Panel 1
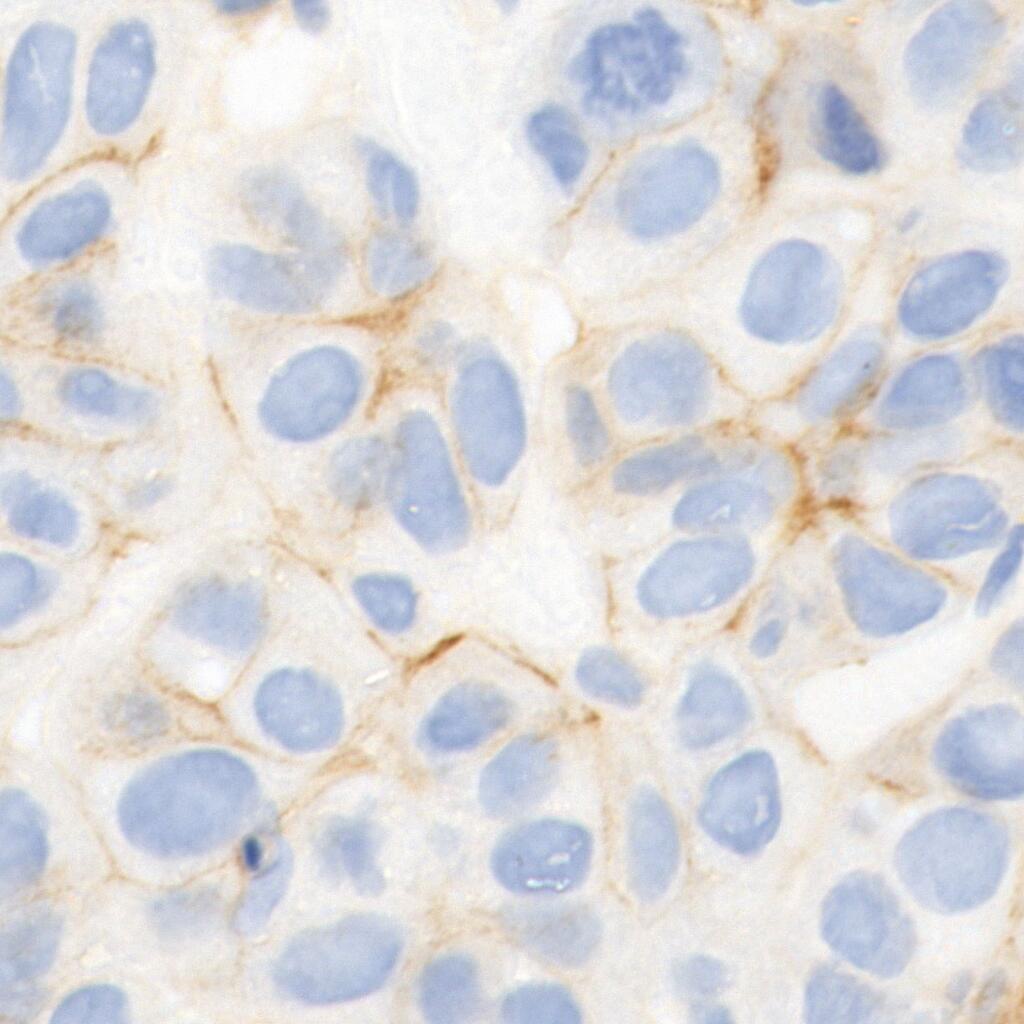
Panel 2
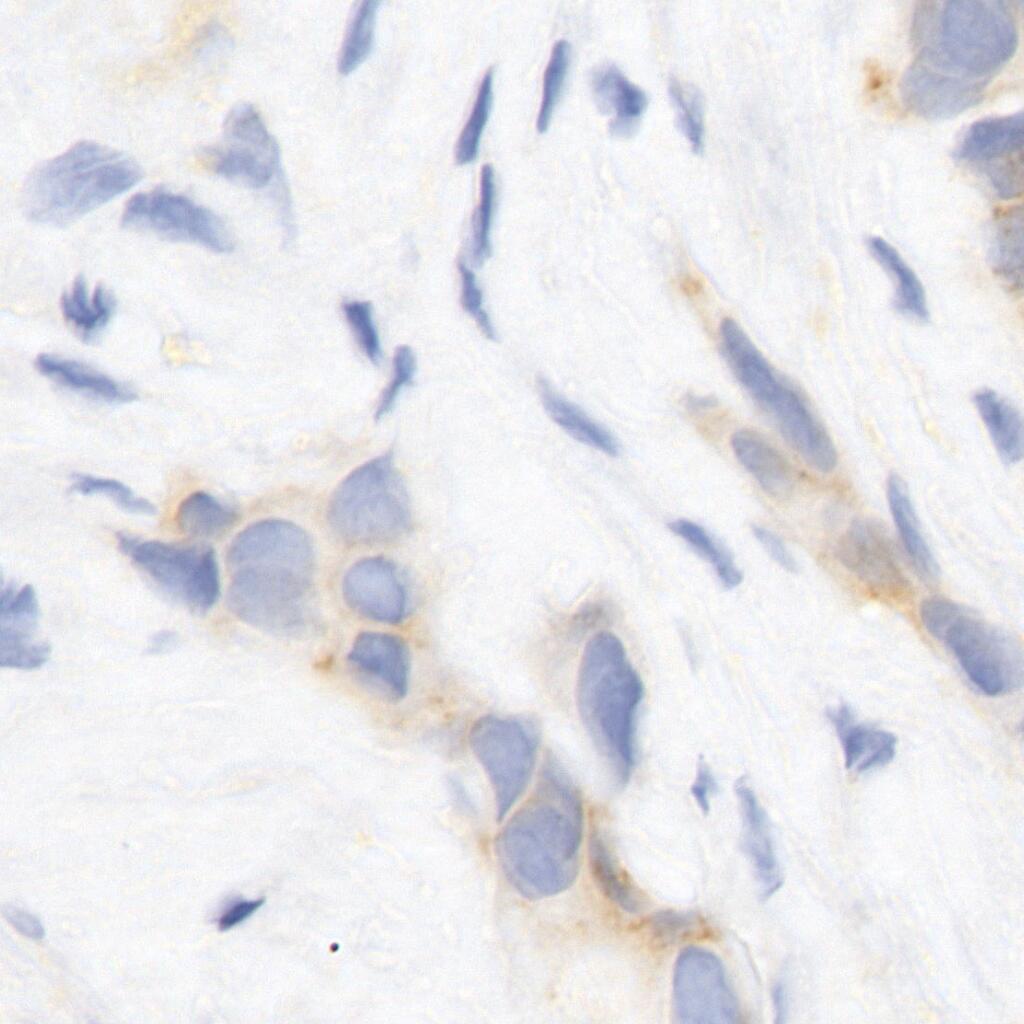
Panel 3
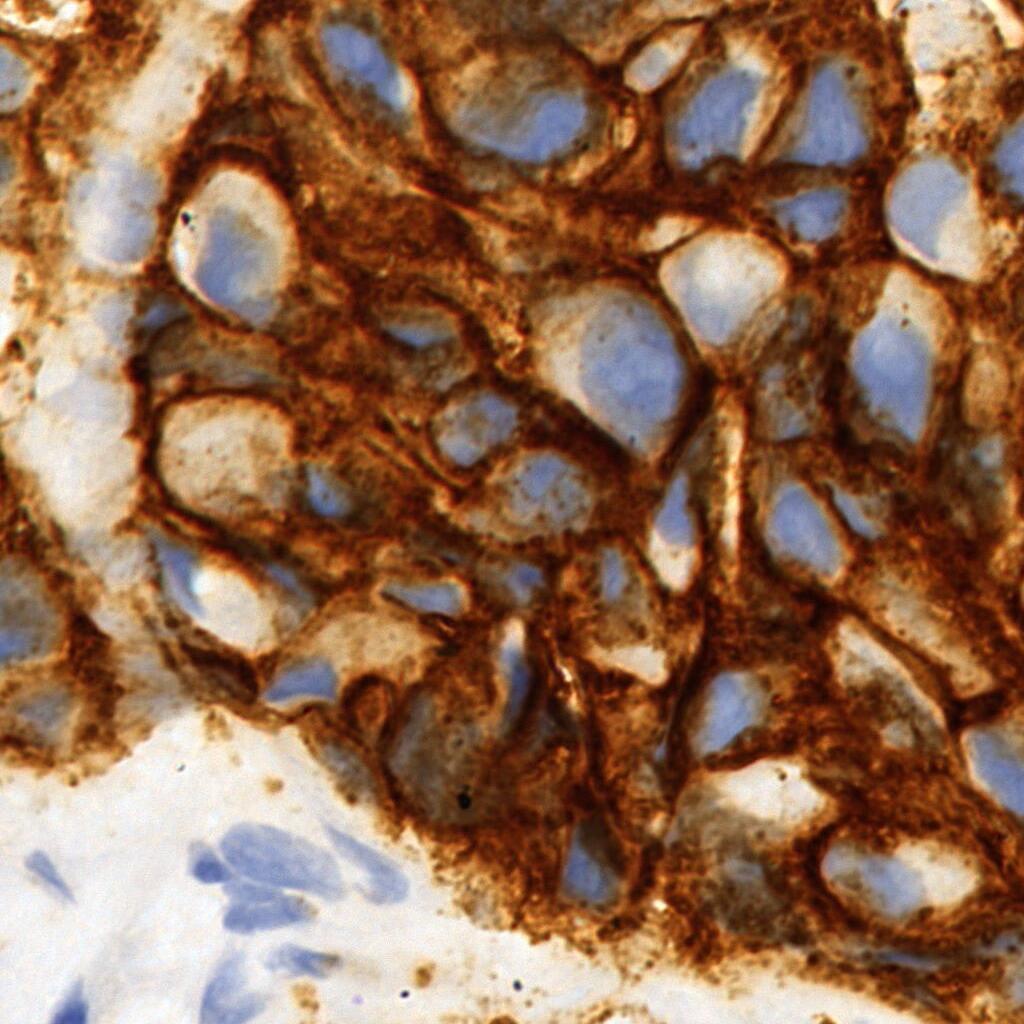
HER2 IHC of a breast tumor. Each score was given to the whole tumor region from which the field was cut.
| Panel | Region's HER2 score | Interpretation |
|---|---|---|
| 1 | 1+ | negative |
| 2 | 1+ | negative |
| 3 | 3+ | positive |